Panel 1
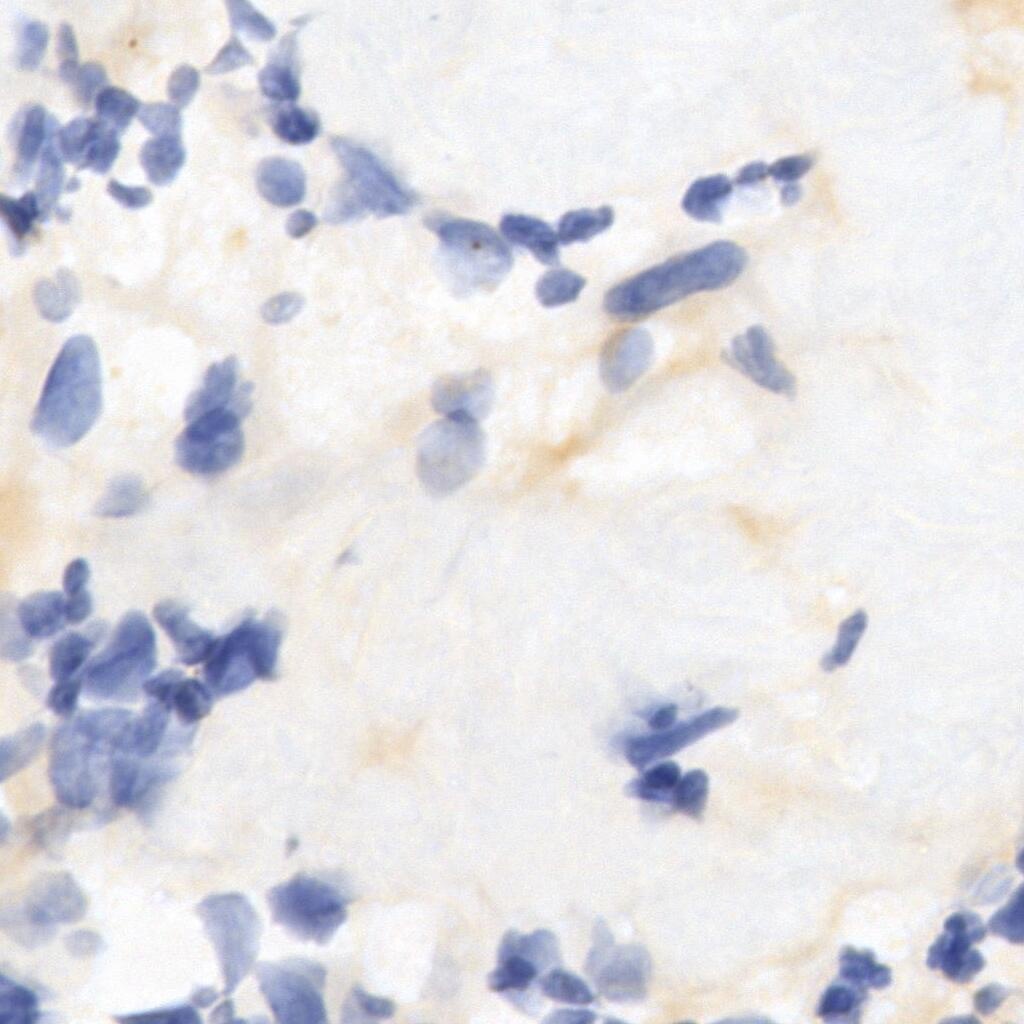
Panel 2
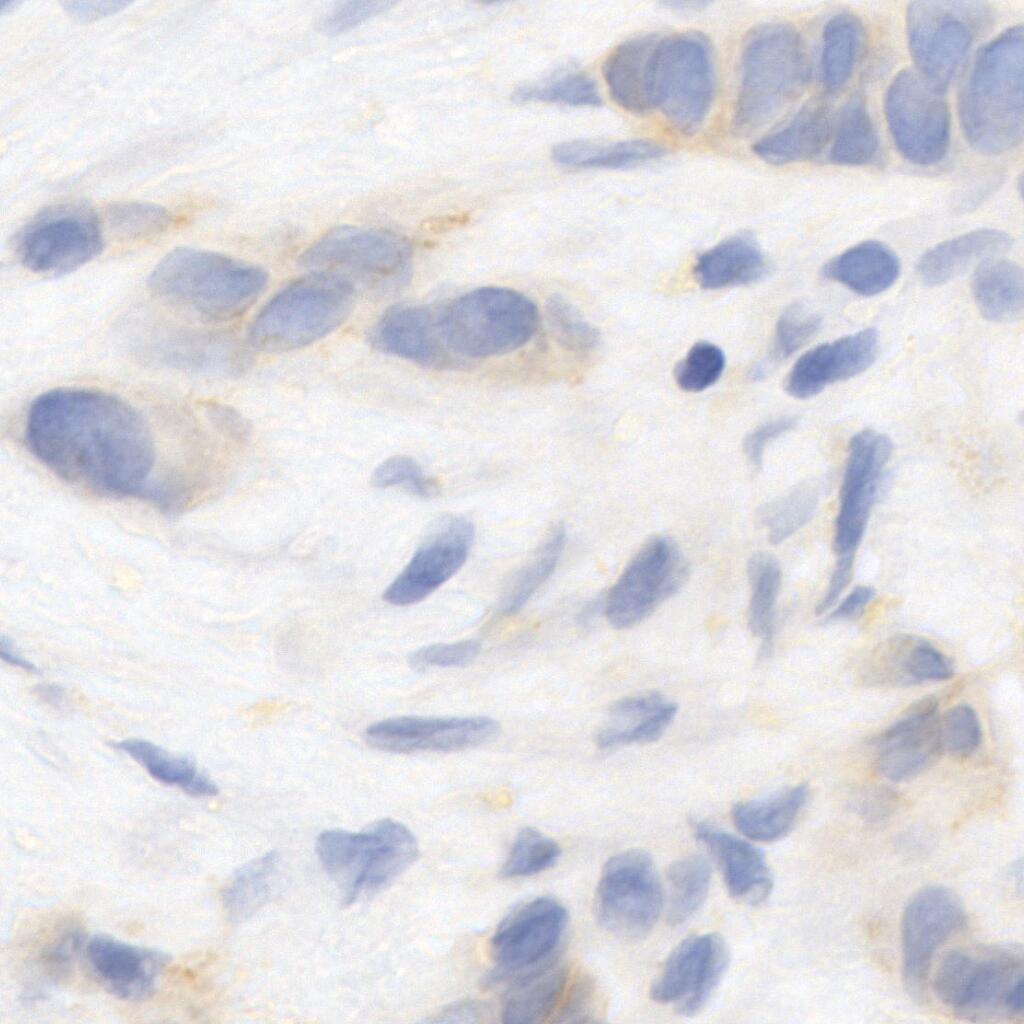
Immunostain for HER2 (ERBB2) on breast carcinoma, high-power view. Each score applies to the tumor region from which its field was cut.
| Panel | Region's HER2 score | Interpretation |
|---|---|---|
| 1 | 0 | negative |
| 2 | 1+ | negative |